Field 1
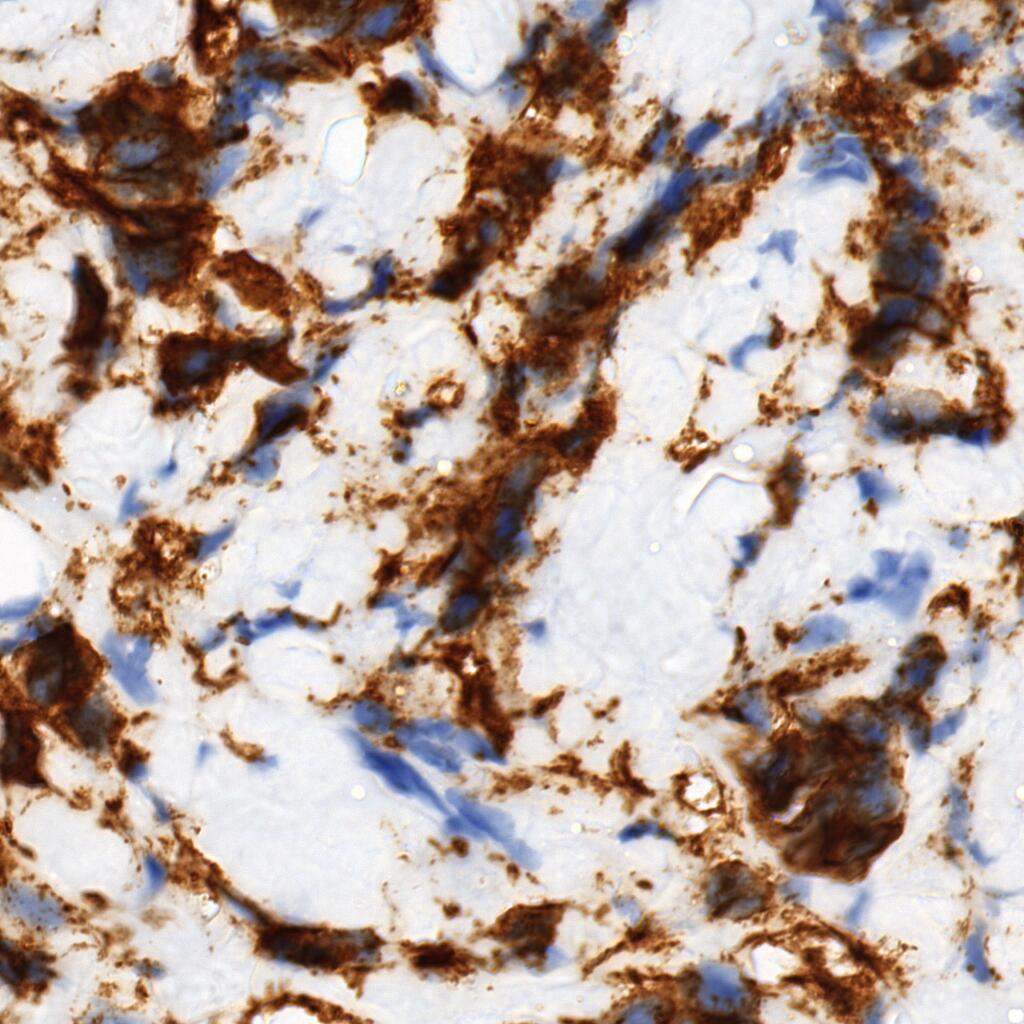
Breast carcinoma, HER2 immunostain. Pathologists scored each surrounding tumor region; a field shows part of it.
Region's HER2 IHC score: 3+
Interpretation: positive
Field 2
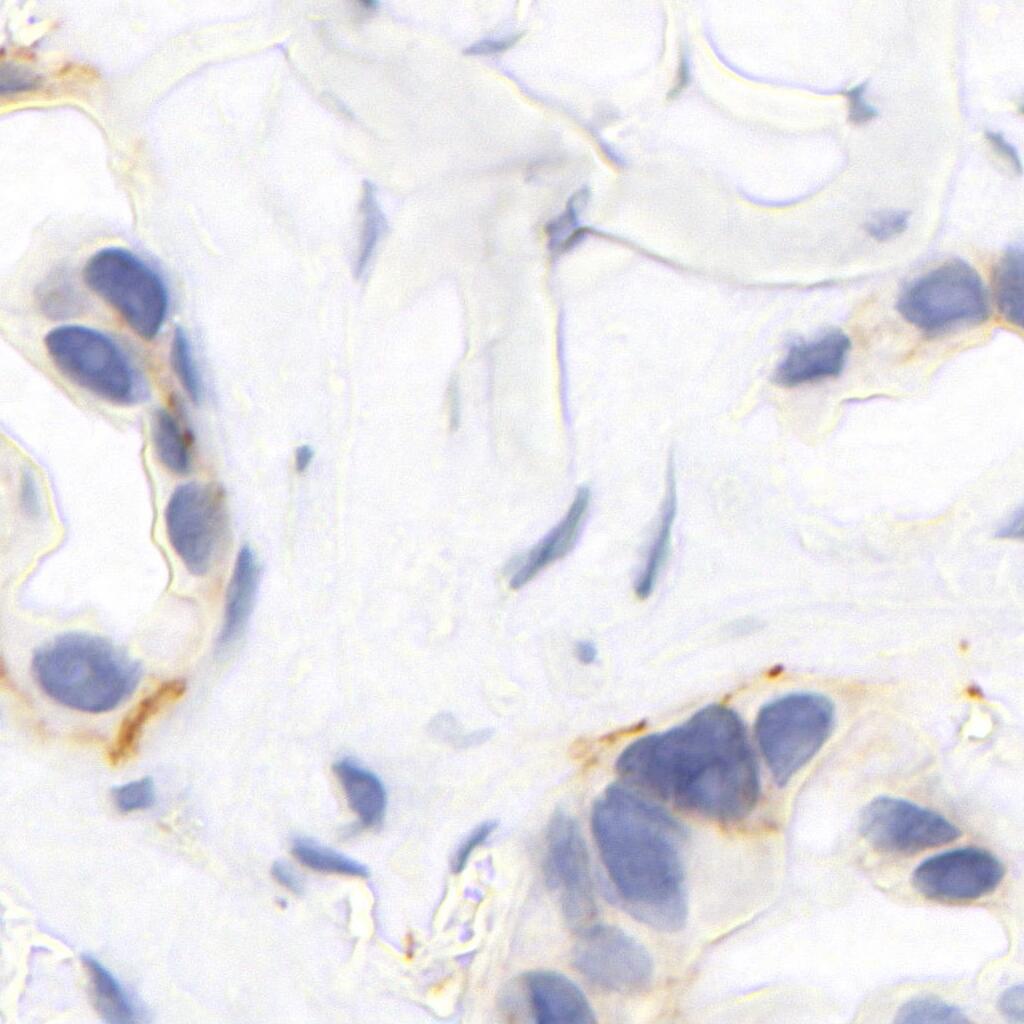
IHC score of the tumor region: 1+
Interpretation: negative